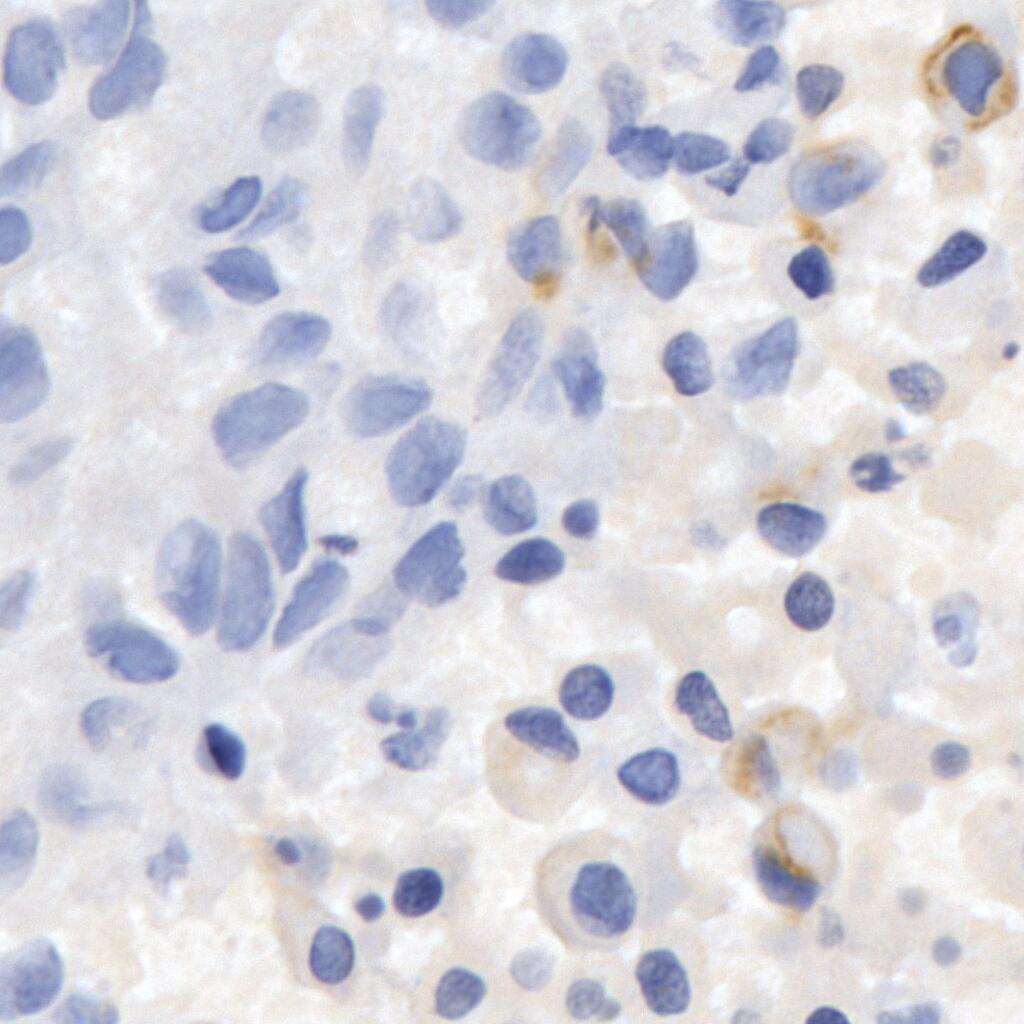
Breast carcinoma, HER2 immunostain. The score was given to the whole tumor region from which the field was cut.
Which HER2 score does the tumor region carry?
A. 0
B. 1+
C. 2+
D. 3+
A. 0